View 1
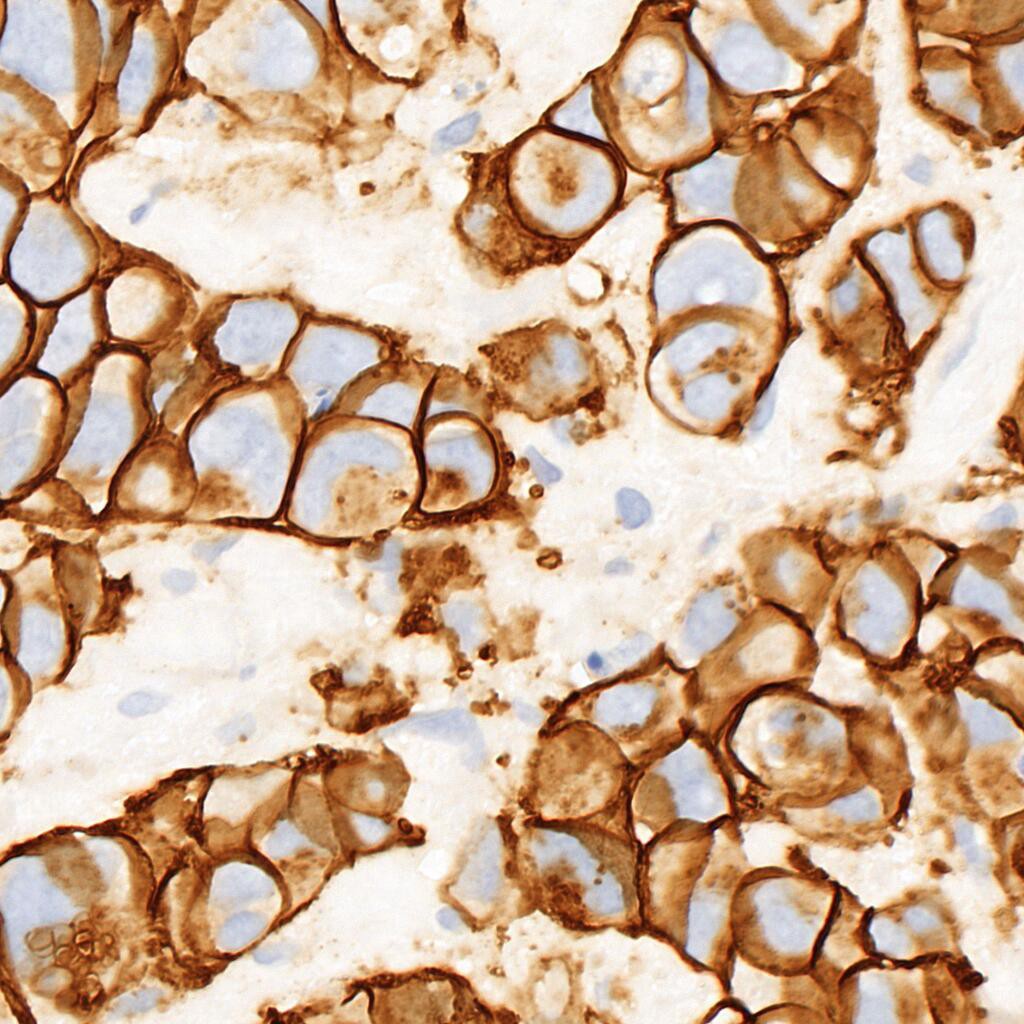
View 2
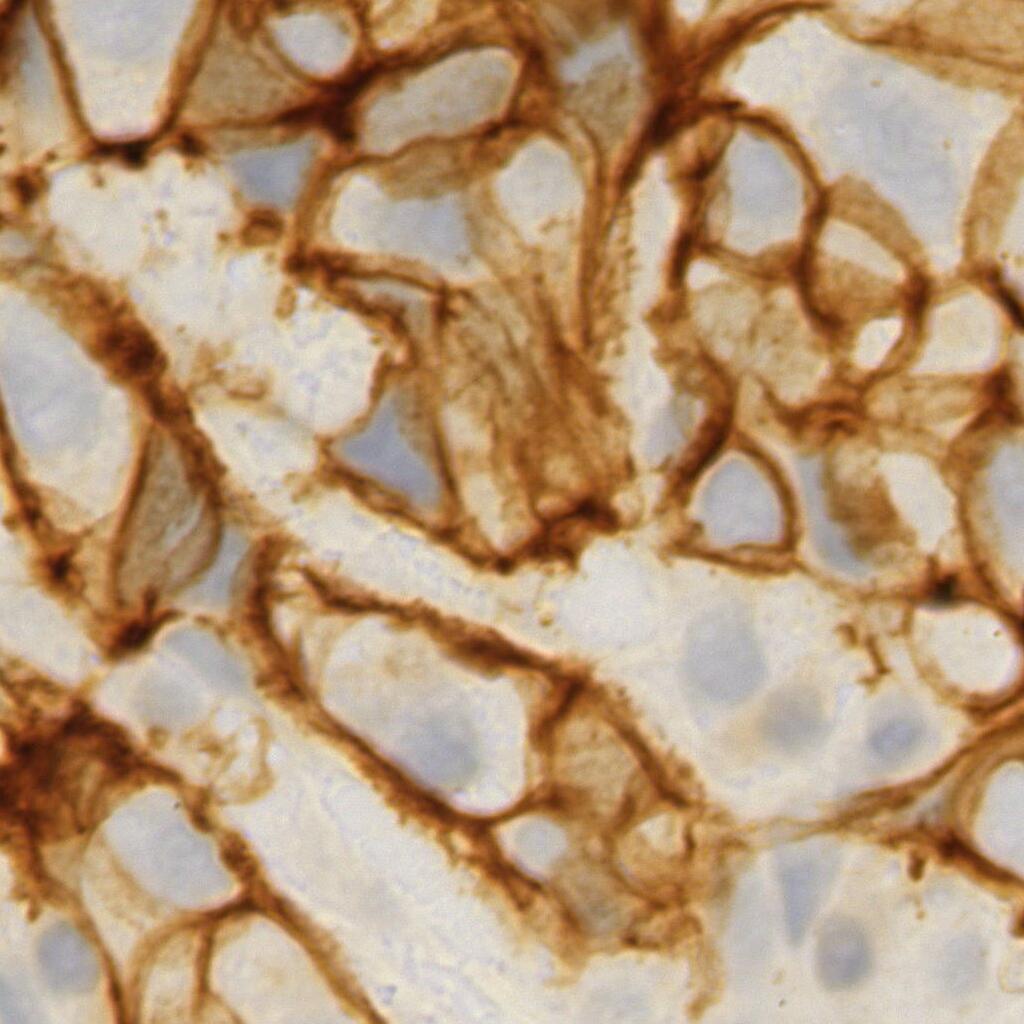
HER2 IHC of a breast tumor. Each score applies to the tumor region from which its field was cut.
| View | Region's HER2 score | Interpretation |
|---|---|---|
| 1 | 3+ | positive |
| 2 | 3+ | positive |